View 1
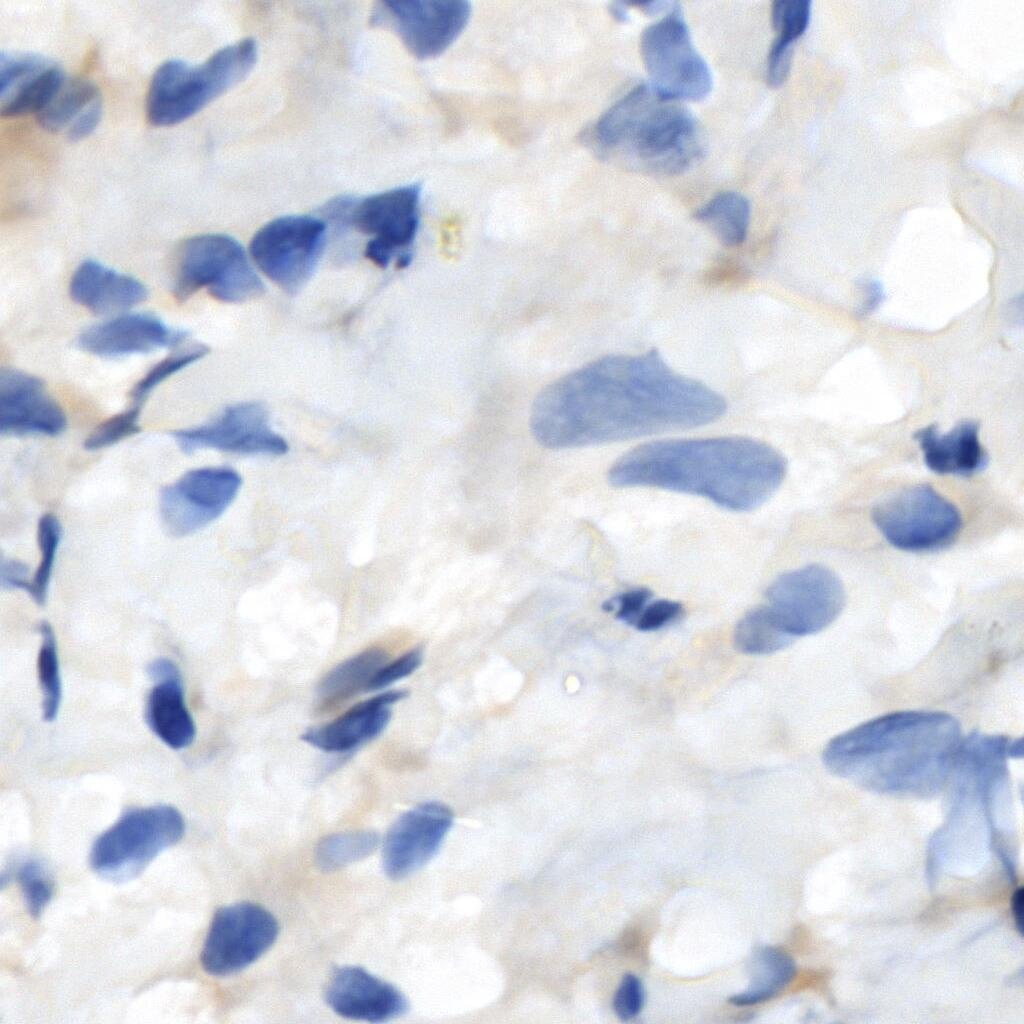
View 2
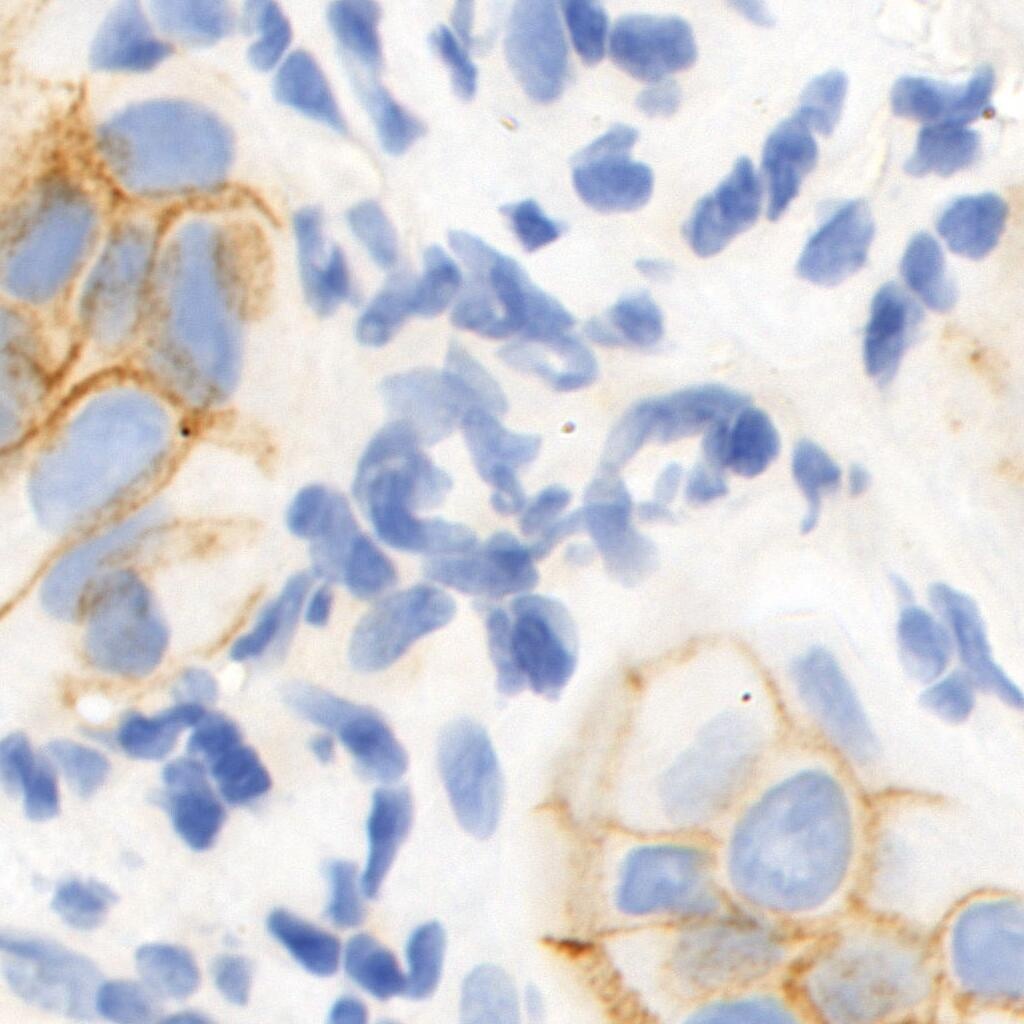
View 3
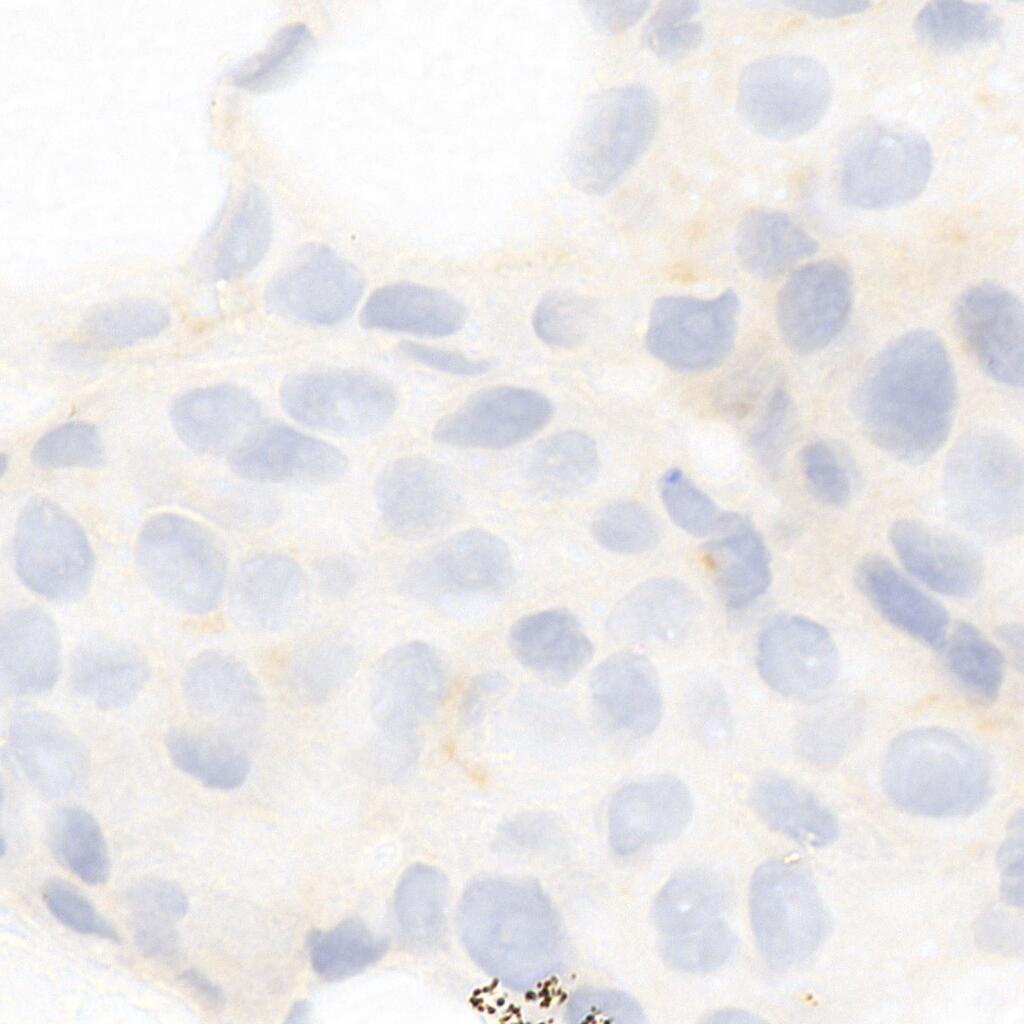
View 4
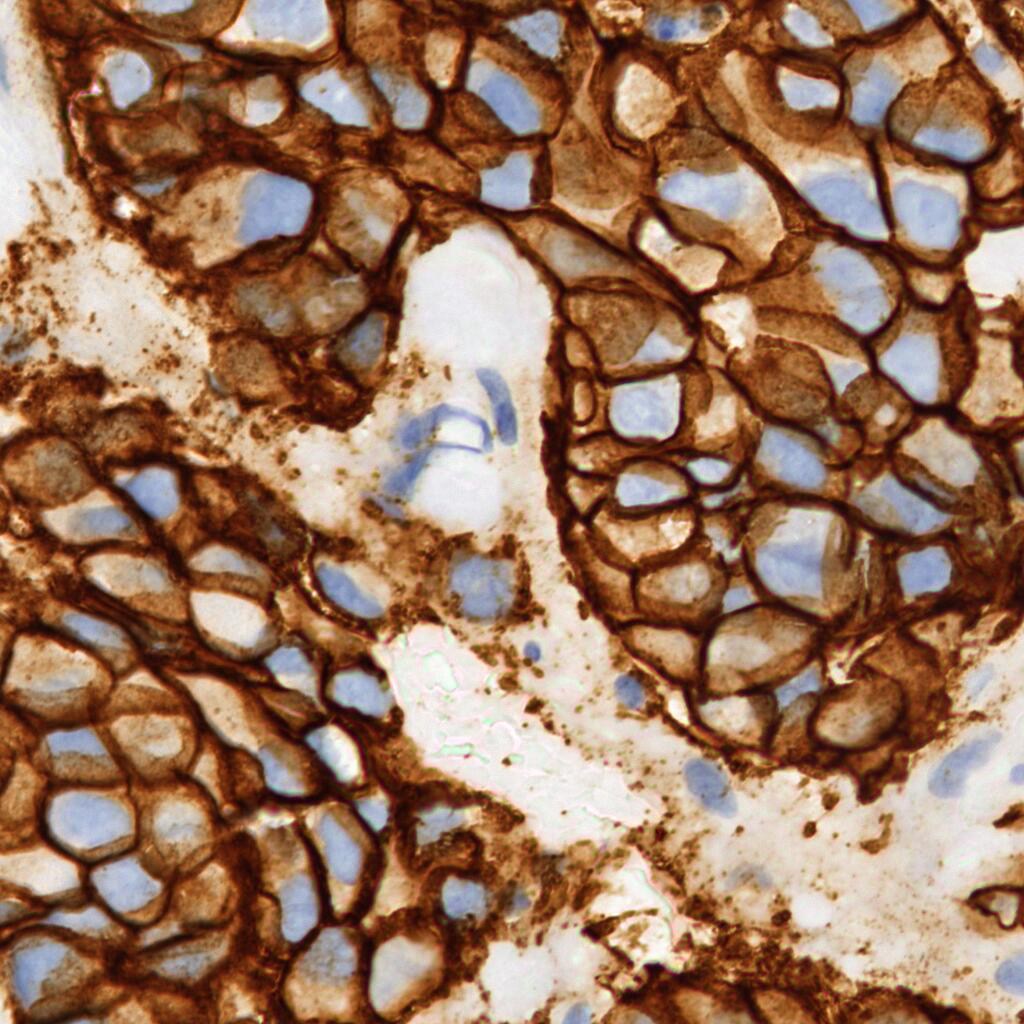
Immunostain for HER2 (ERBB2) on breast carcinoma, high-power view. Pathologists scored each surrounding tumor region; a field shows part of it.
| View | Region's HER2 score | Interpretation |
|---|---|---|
| 1 | 0 | negative |
| 2 | 2+ | equivocal |
| 3 | 0 | negative |
| 4 | 3+ | positive |